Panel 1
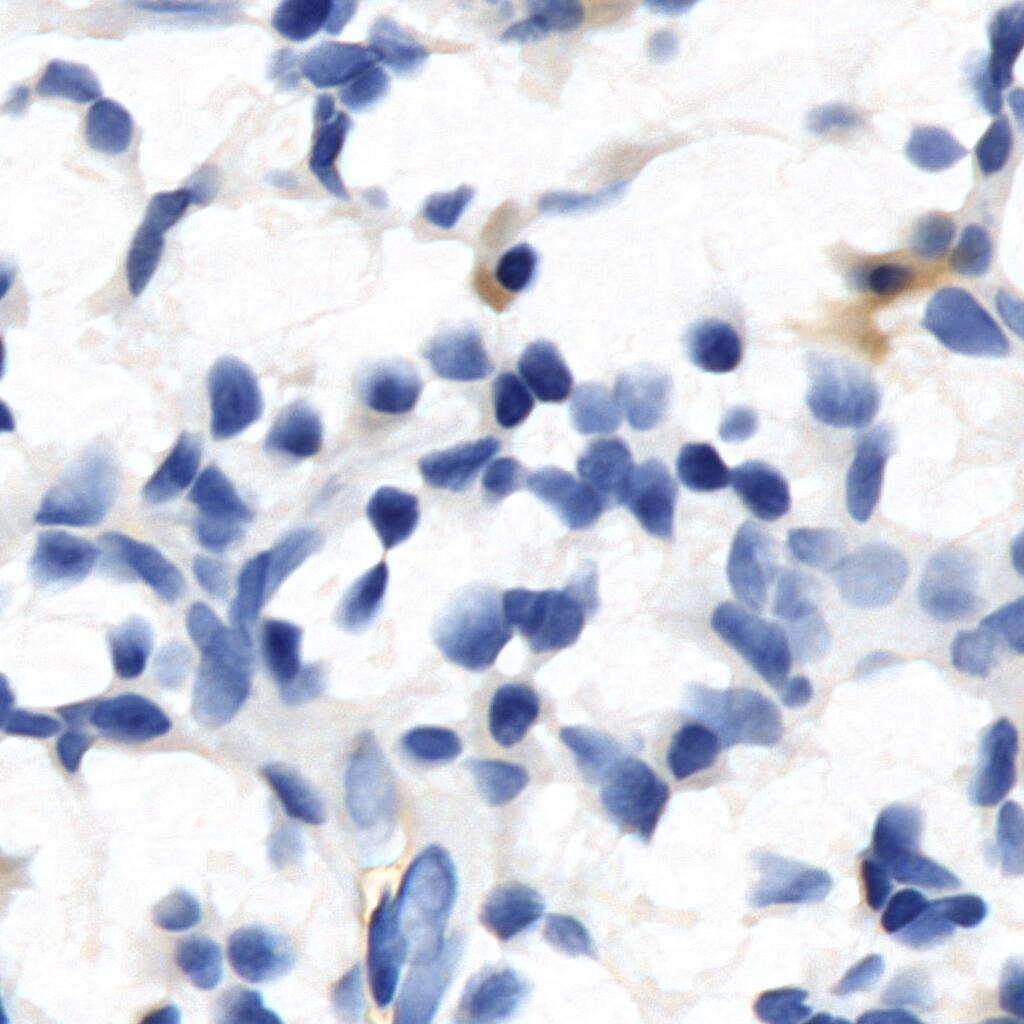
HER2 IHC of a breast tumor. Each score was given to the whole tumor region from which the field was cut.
The region is negative for HER2 by immunohistochemistry (score 0). A patient's HER2 score is read over the whole tumor, not one field.
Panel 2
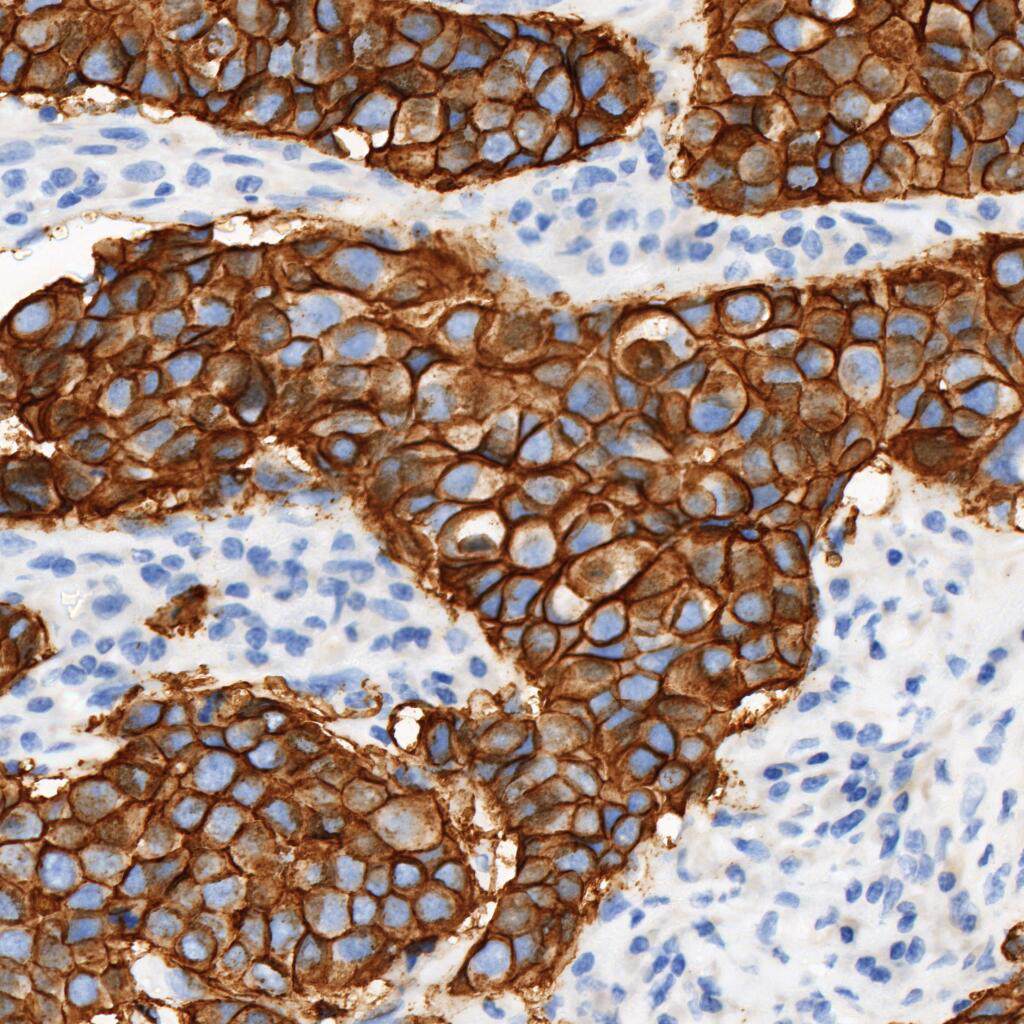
HER2 score of the region: 3+, positive. This score means intense, complete circumferential membrane staining in over 10% of tumor cells.